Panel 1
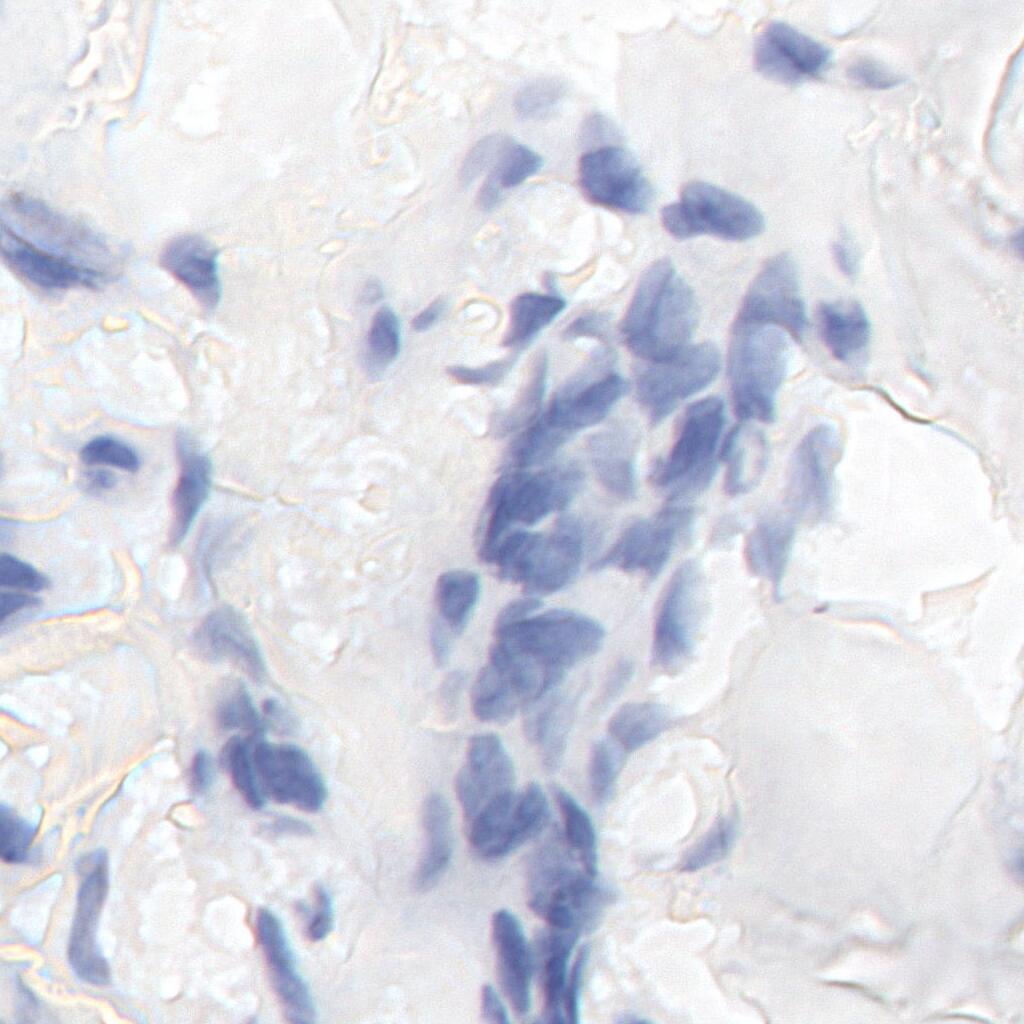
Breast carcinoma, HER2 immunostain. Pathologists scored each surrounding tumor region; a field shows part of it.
The region is negative for HER2 by immunohistochemistry (score 0).
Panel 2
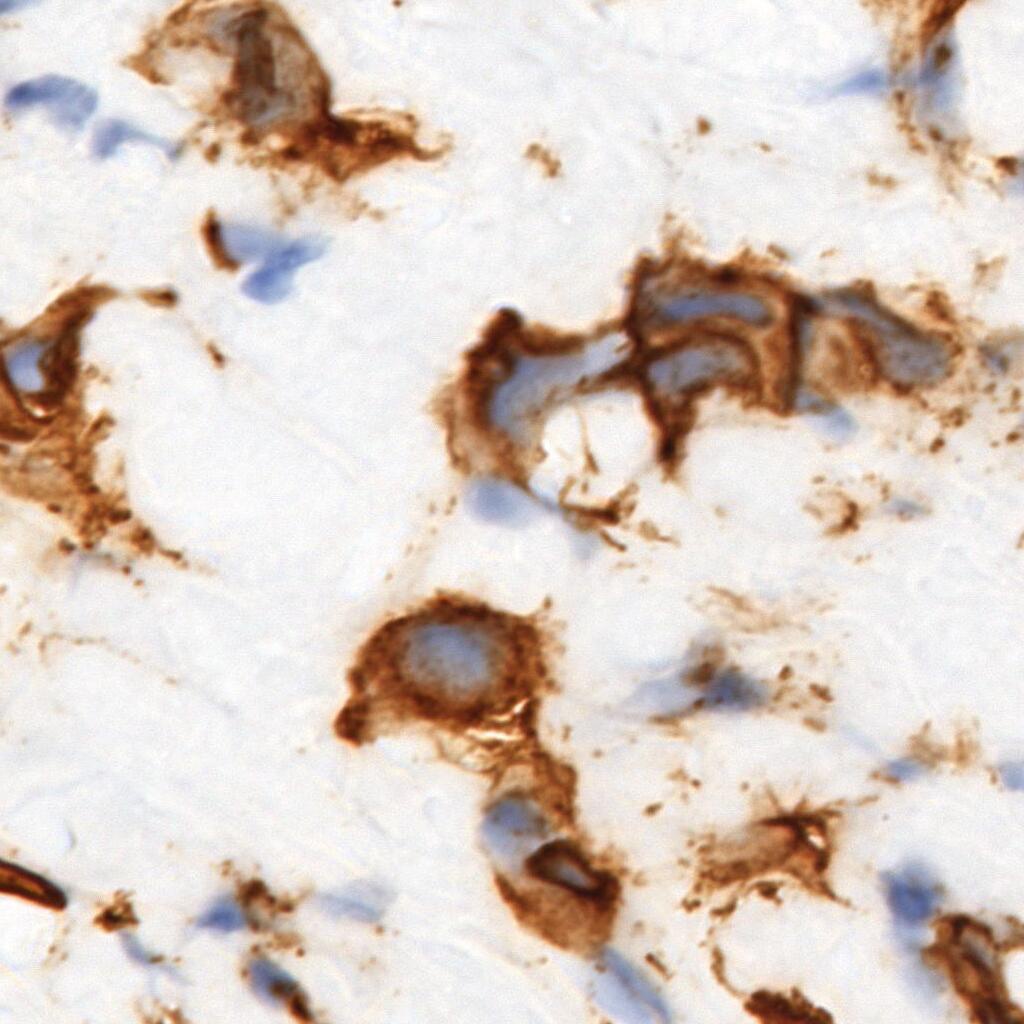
The region scores 3+, a score defined as intense, complete circumferential membrane staining in over 10% of tumor cells. The result is positive.
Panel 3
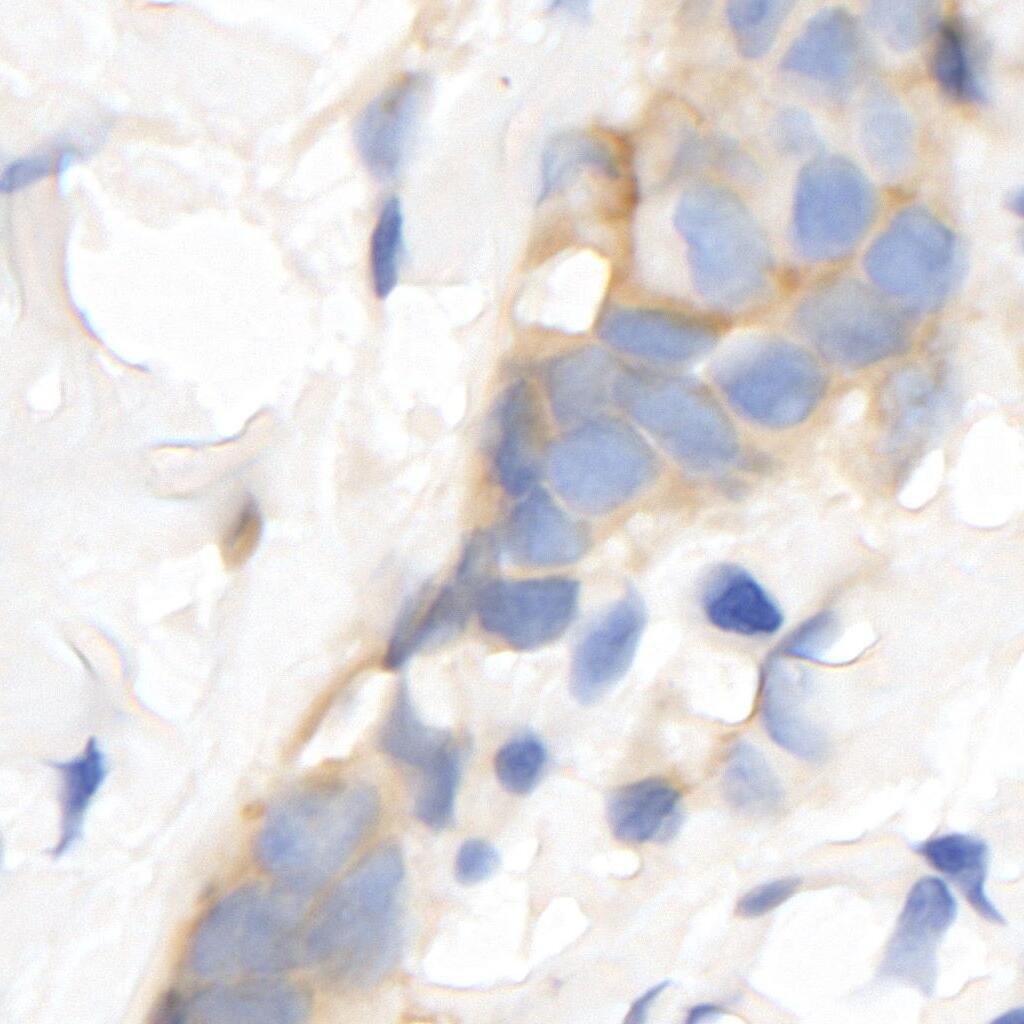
The region scores 1+, which is negative.